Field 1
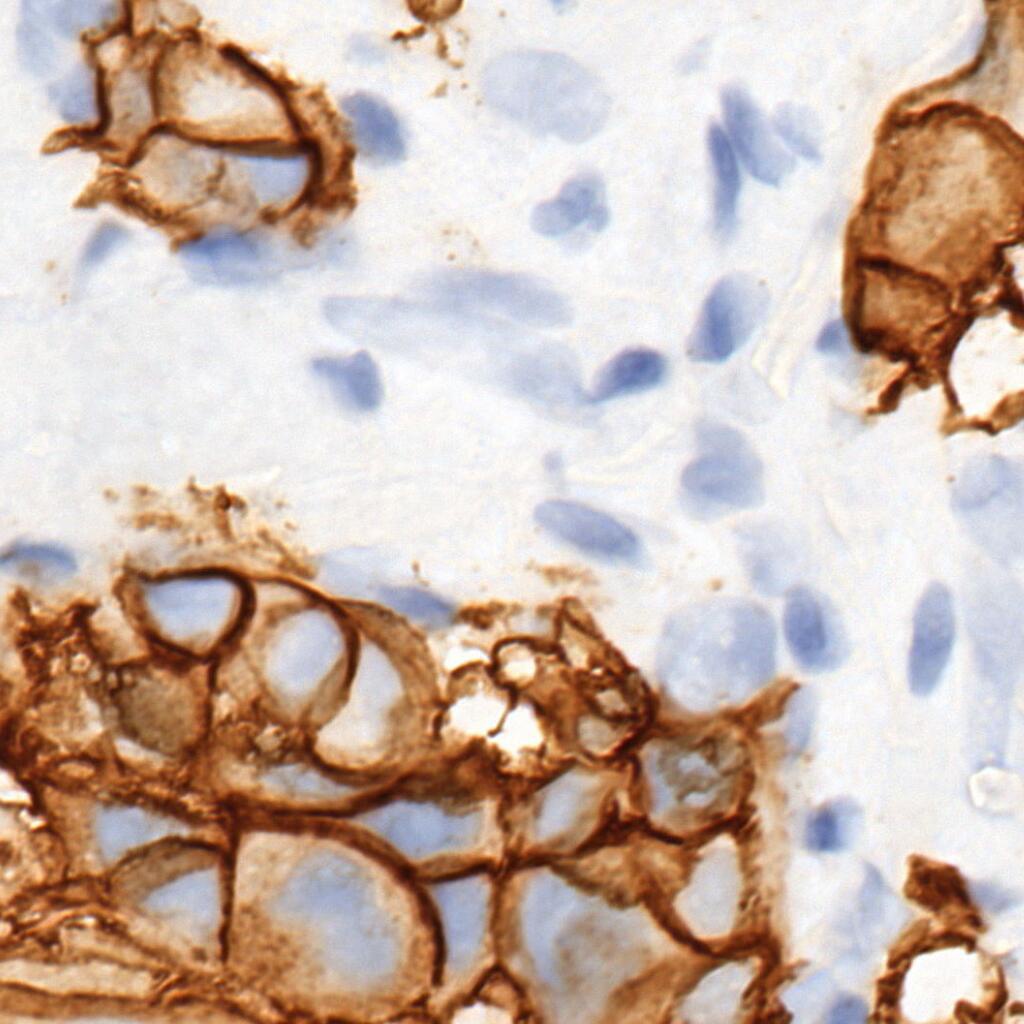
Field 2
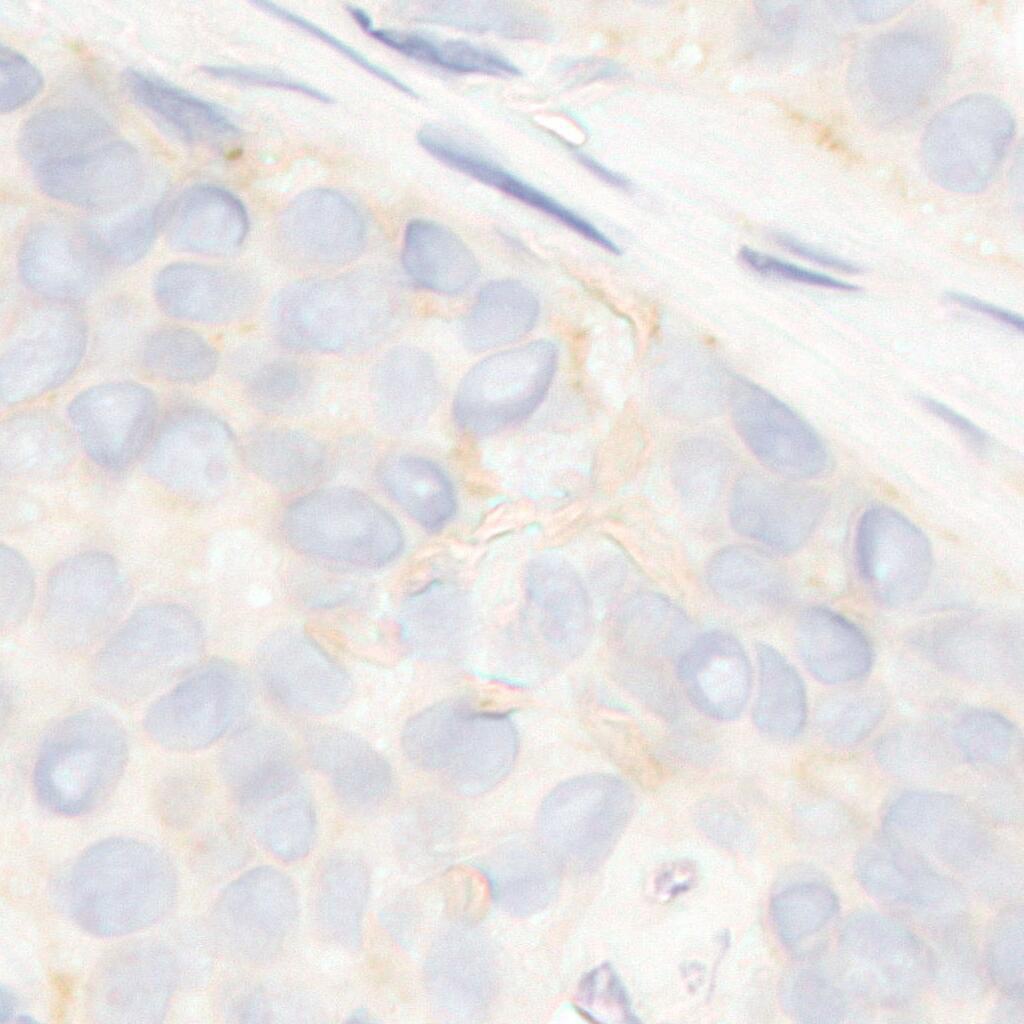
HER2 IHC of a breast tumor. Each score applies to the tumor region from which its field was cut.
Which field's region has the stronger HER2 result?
The region of Field 1 (3+) scores higher than the region of Field 2 (0).
Field 1: positive.
Field 2: negative.